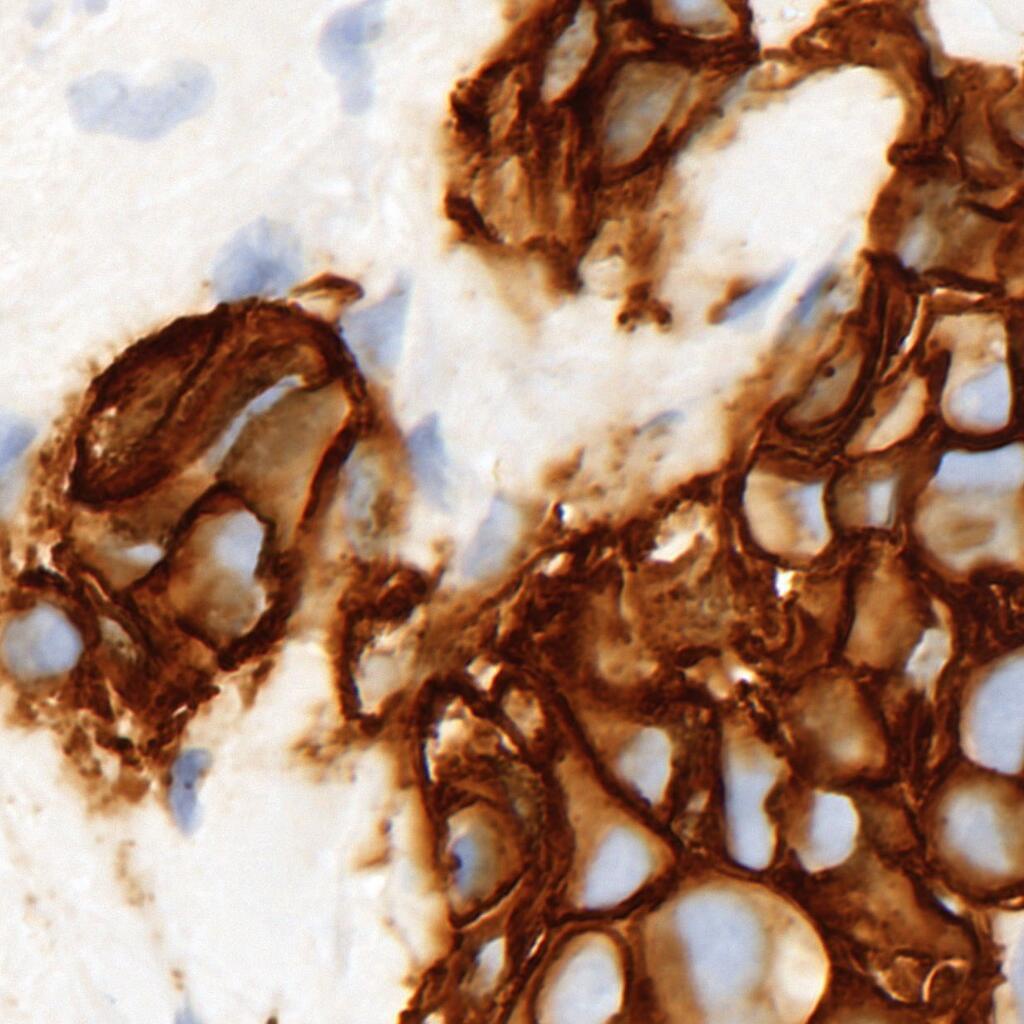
HER2 IHC of a breast tumor.
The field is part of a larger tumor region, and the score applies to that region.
HER2 score of the region: 3+ (positive).